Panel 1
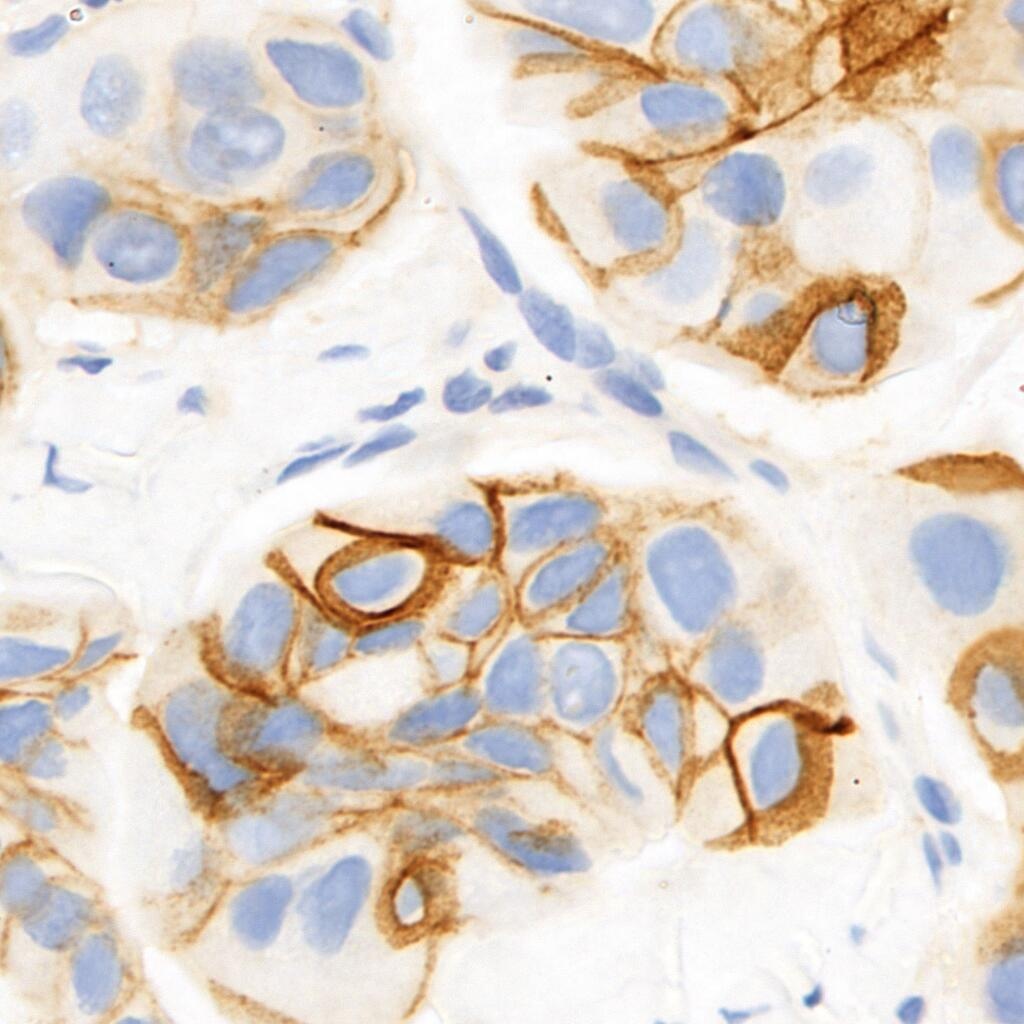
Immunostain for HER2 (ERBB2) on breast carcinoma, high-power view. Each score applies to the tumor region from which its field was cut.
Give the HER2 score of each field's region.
IHC score of the tumor region: 2+ (equivocal).
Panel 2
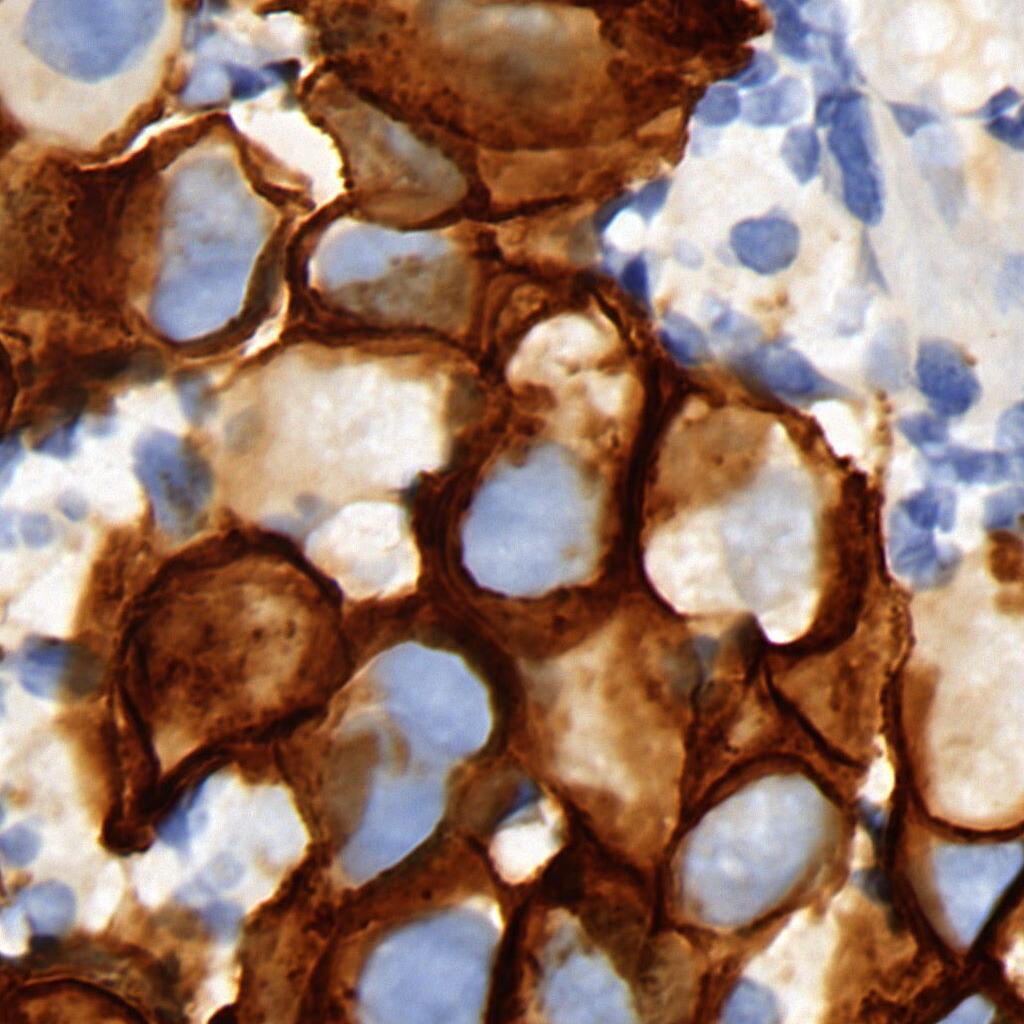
Region's HER2 IHC score: 3+, positive.
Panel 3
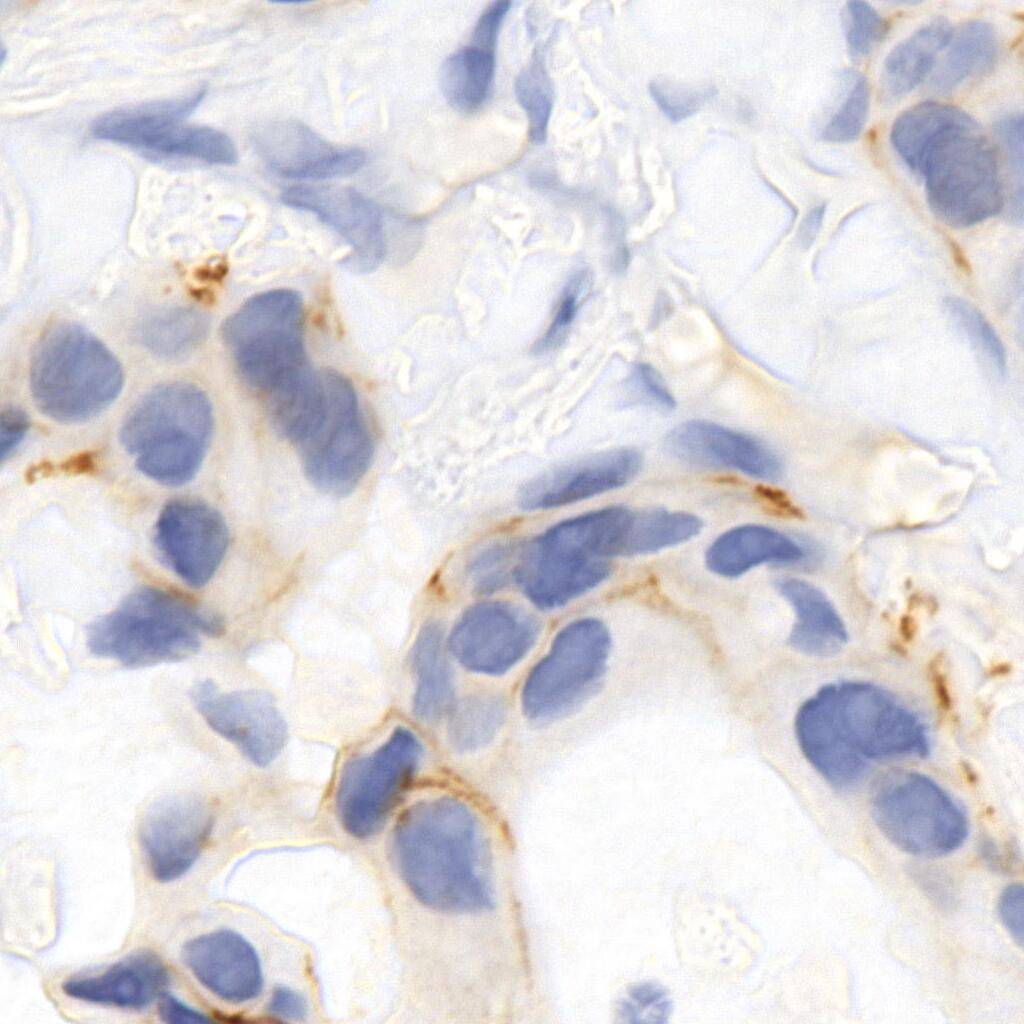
The region scores 1+, a score defined as faint or weak, incomplete membrane staining. The result is negative.